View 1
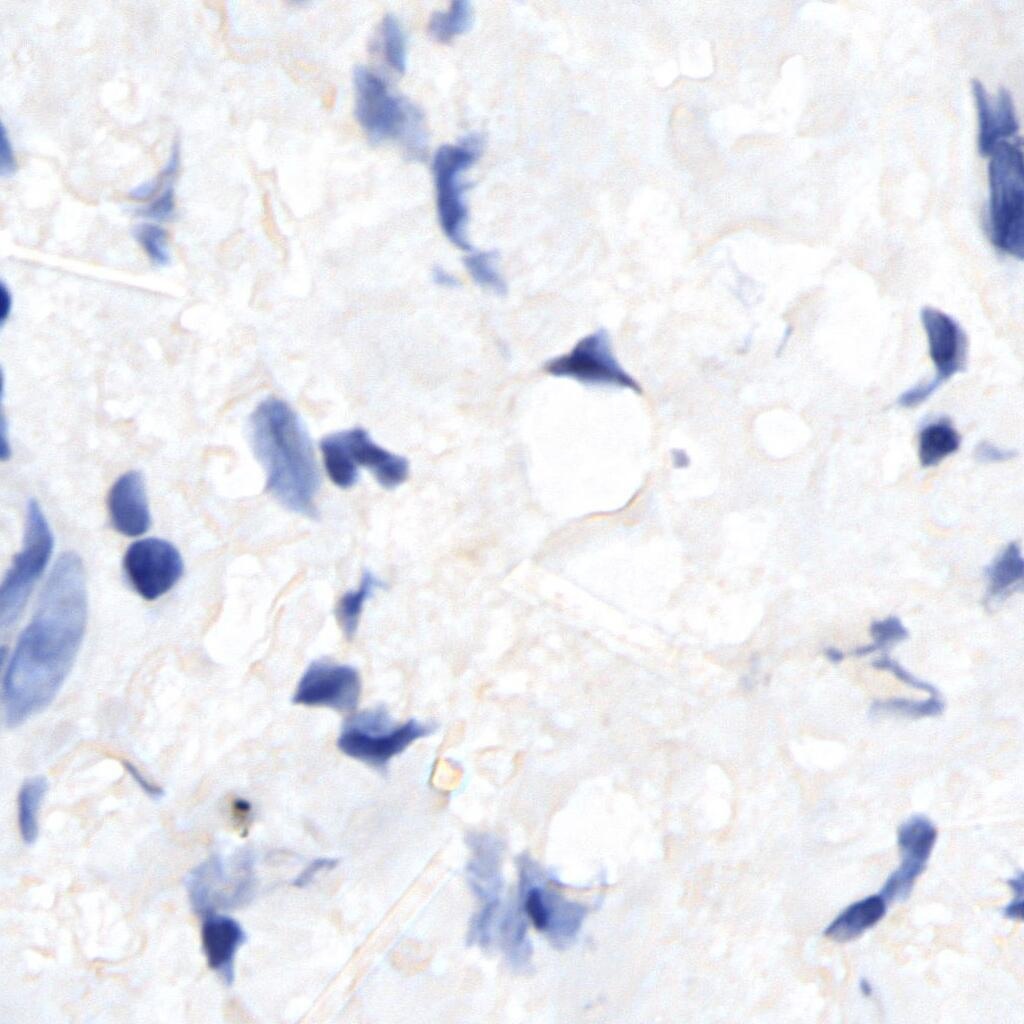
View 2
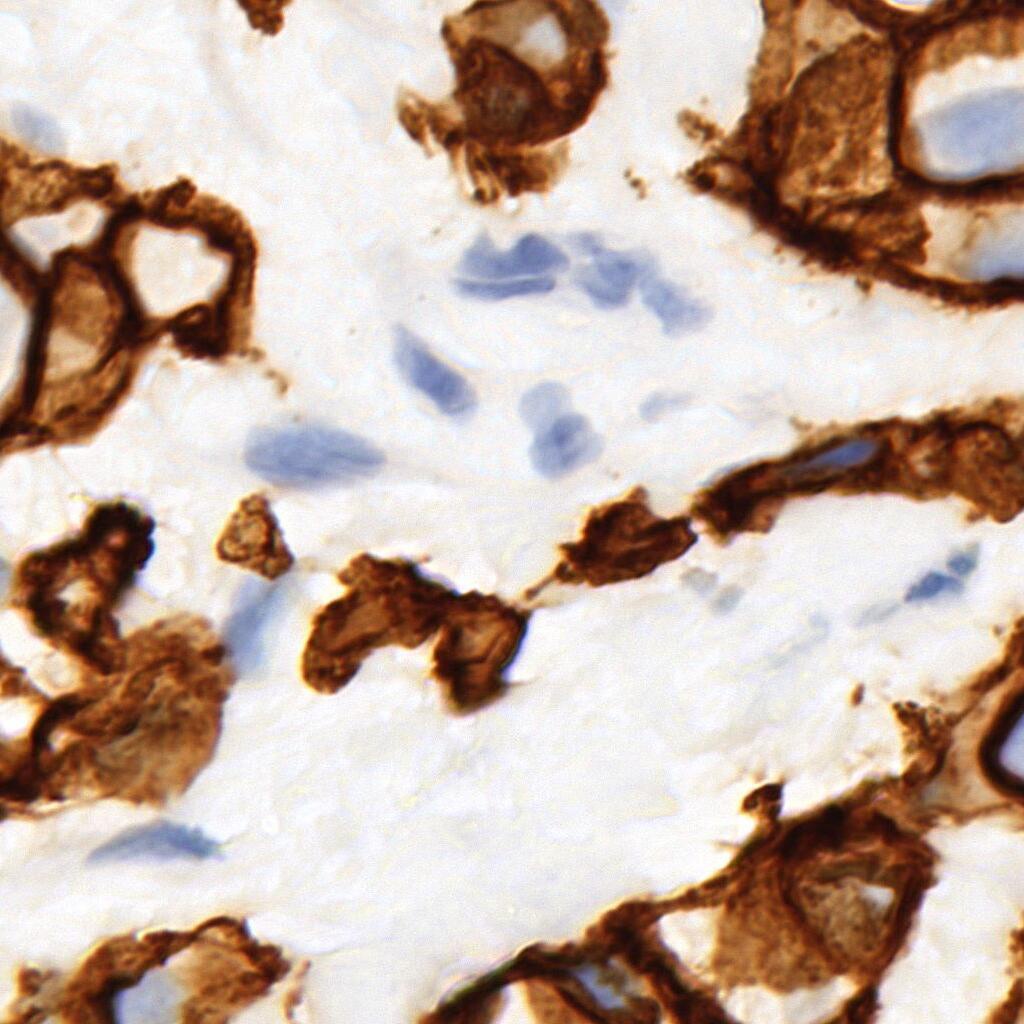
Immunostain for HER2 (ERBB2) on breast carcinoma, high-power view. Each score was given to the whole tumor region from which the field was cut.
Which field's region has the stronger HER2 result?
The region of View 2 (3+) scores higher than the region of View 1 (0).
View 1: negative.
View 2: positive.